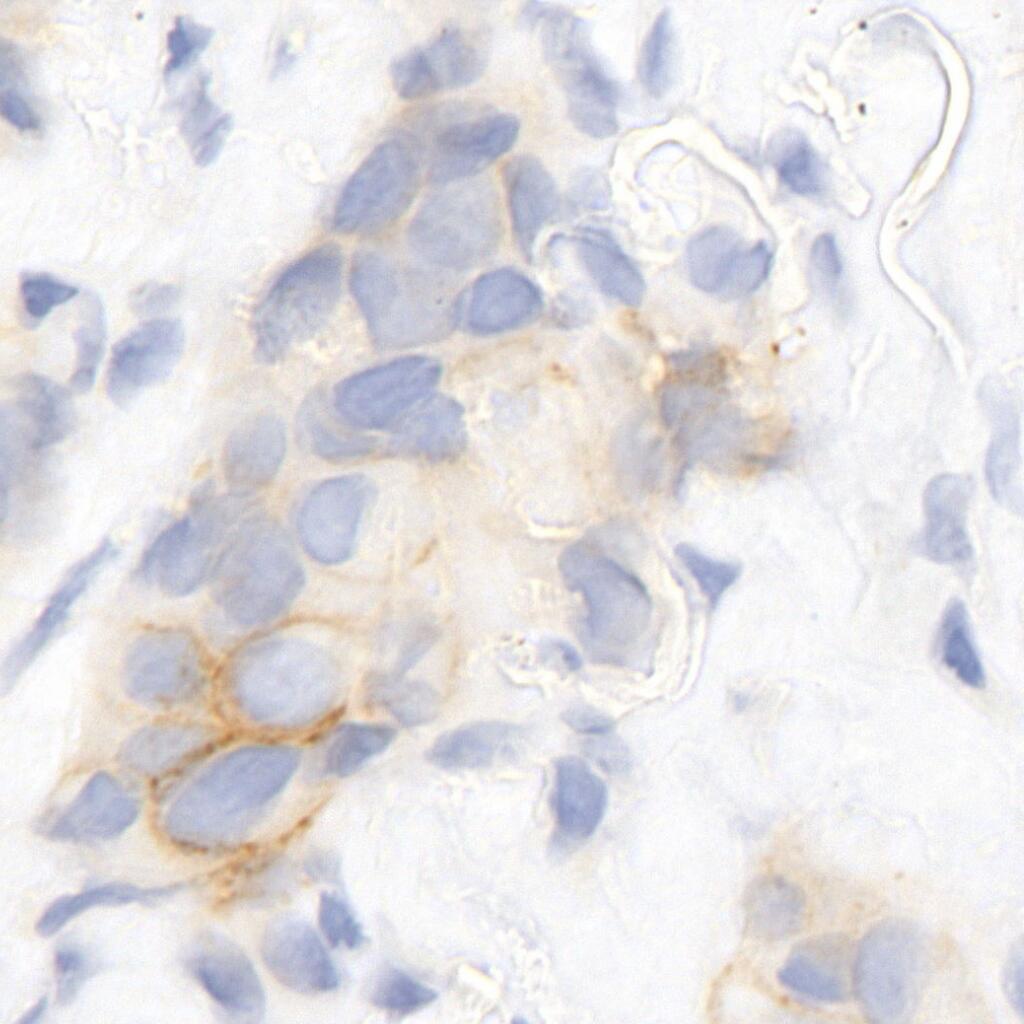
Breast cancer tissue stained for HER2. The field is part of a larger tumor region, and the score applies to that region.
HER2 score of the region: 1+
Interpretation: negative